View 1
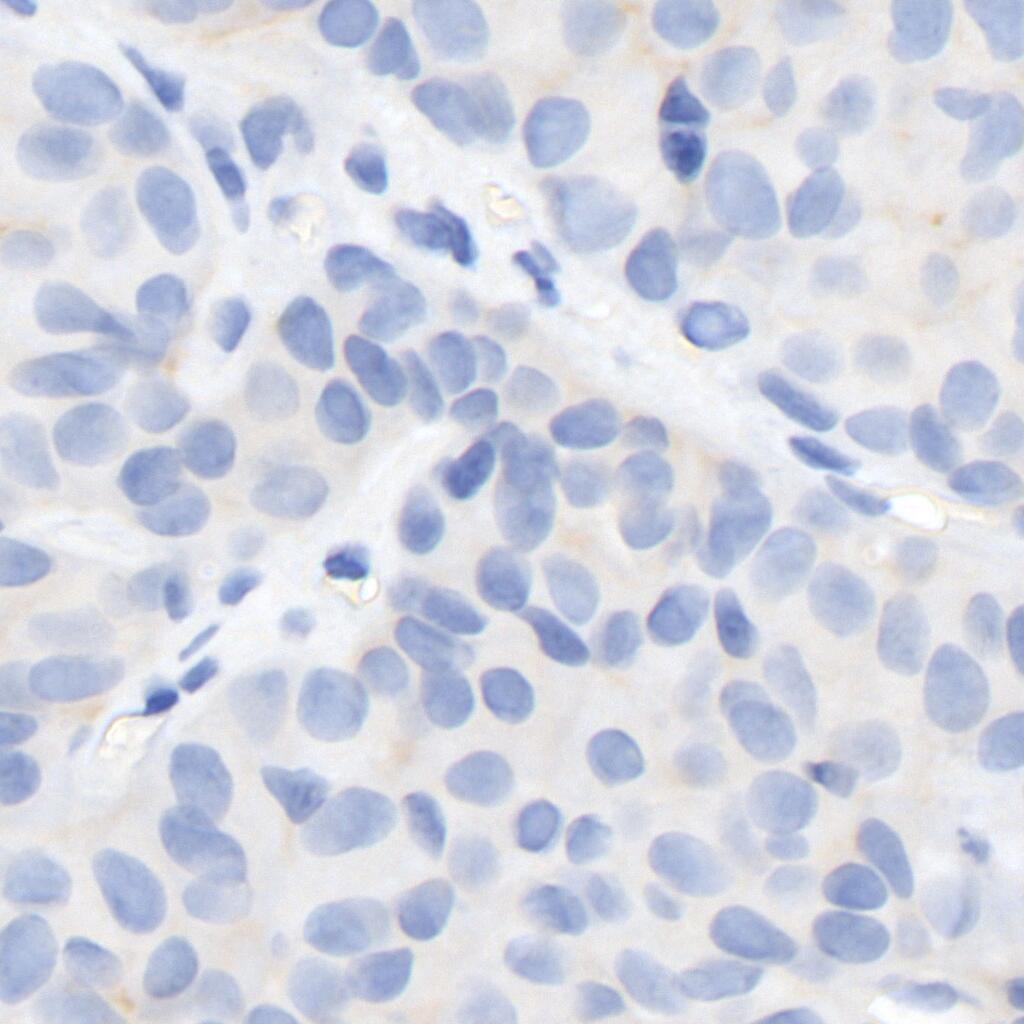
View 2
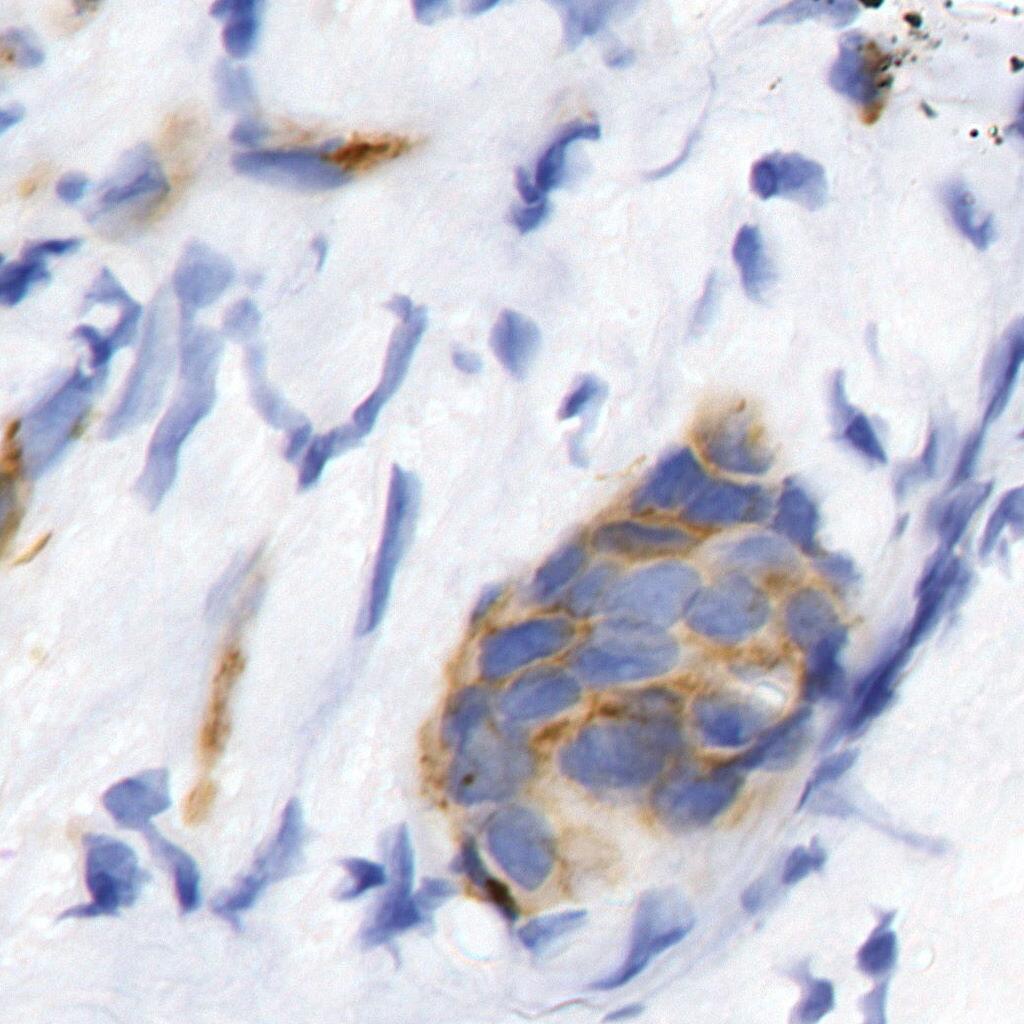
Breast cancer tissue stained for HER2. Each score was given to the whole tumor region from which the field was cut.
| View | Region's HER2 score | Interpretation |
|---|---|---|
| 1 | 0 | negative |
| 2 | 1+ | negative |